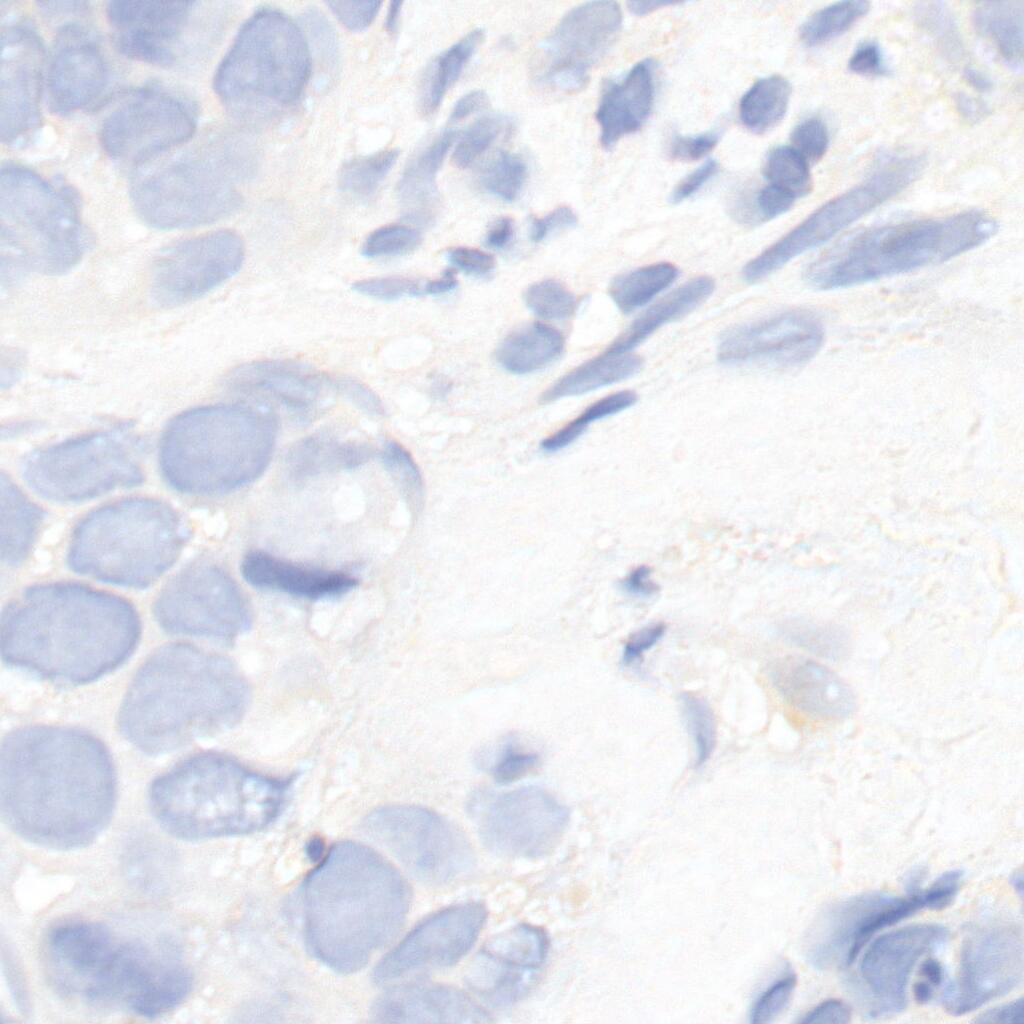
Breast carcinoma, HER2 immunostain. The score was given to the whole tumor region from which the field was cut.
The region is negative for HER2 by immunohistochemistry (score 0). A patient's HER2 score is read over the whole tumor, not one field.